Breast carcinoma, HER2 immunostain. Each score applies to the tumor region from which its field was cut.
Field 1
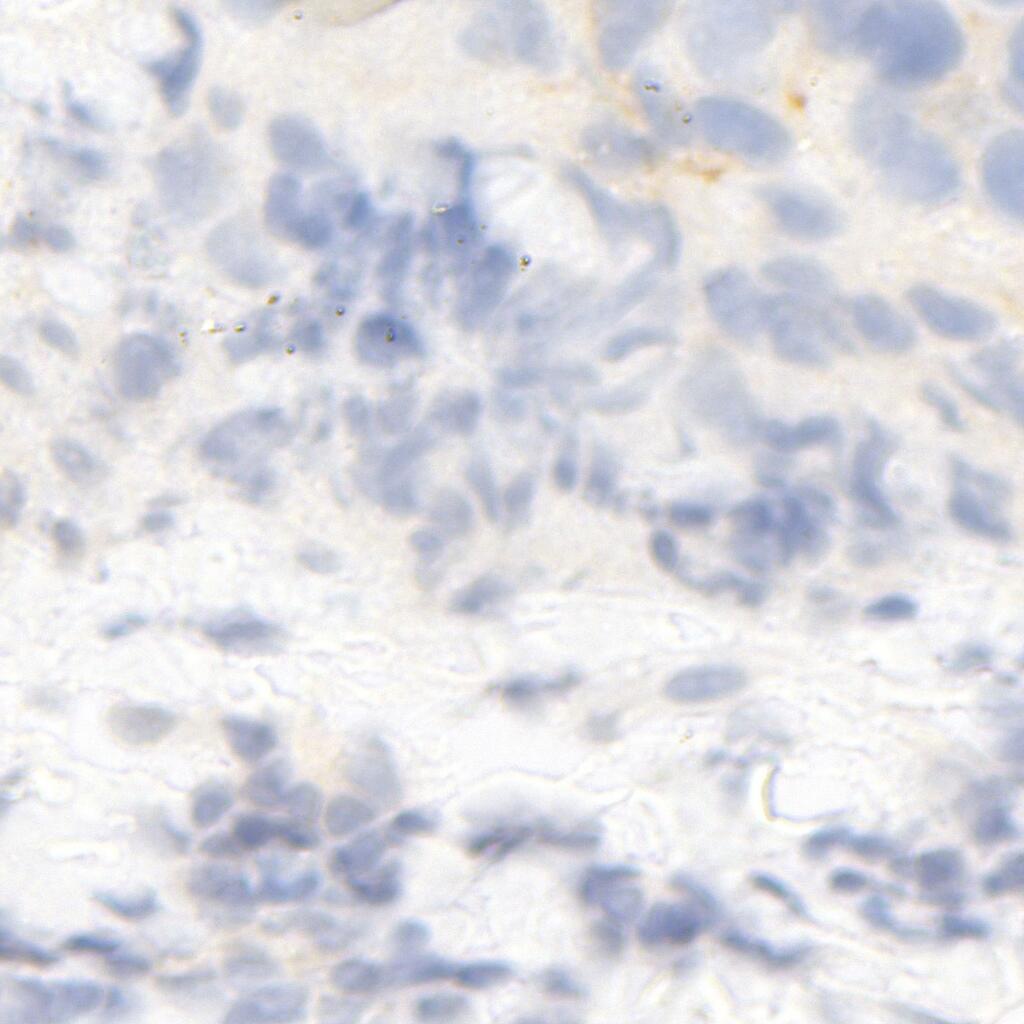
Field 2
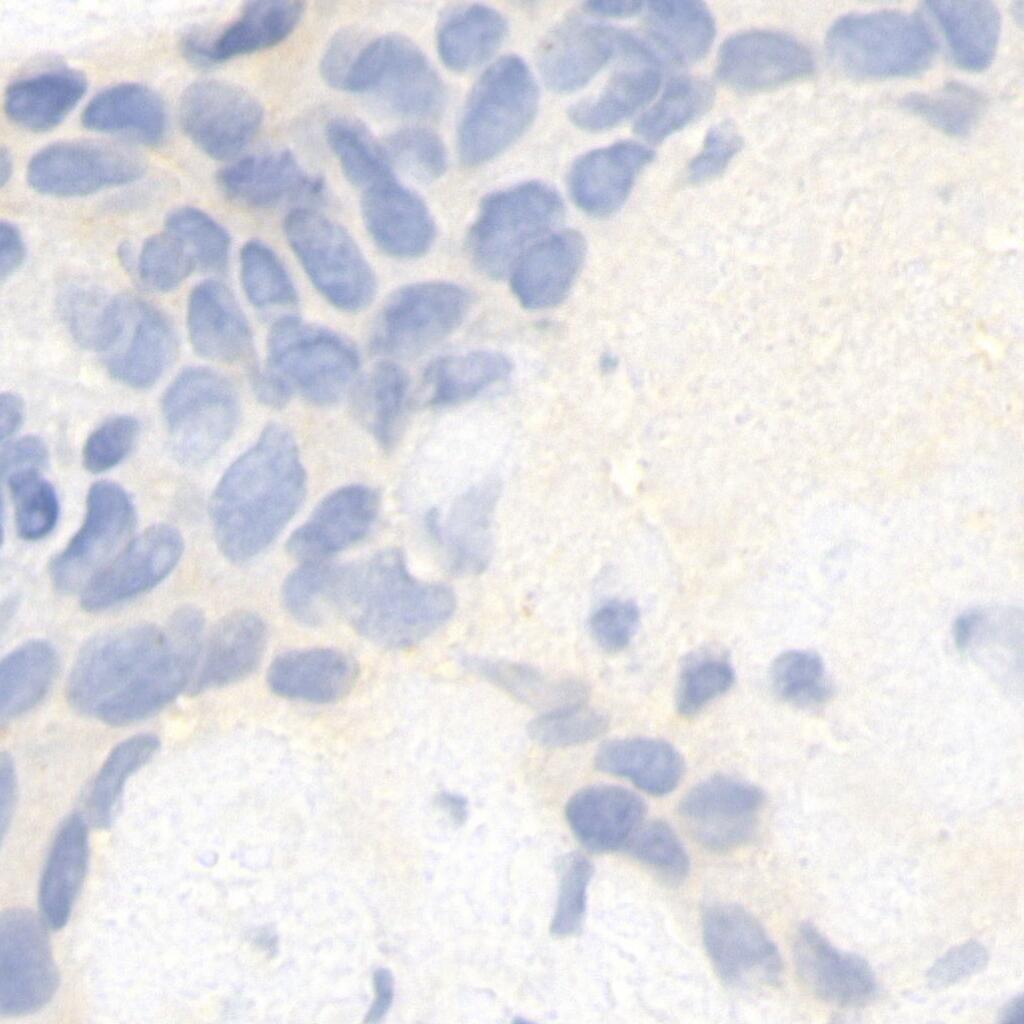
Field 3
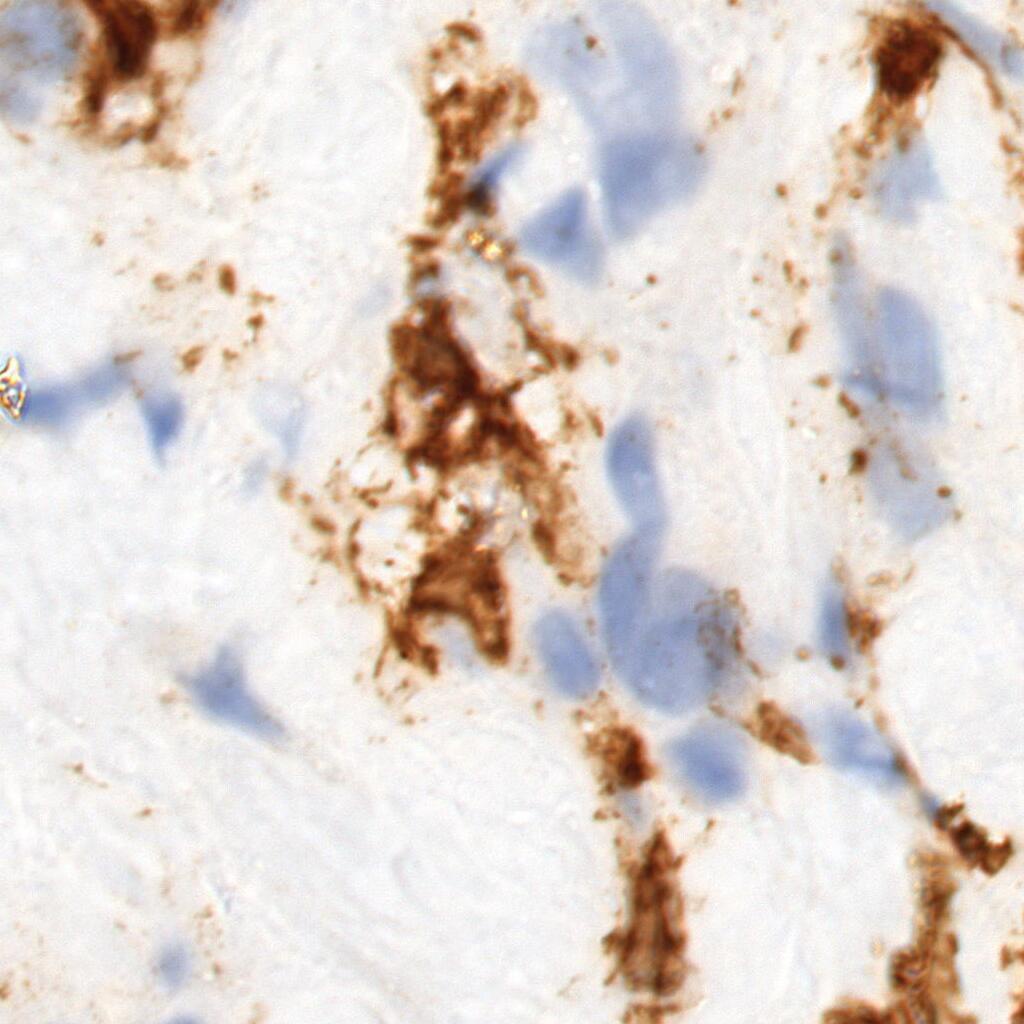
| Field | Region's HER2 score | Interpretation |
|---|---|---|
| 1 | 0 | negative |
| 2 | 0 | negative |
| 3 | 3+ | positive |